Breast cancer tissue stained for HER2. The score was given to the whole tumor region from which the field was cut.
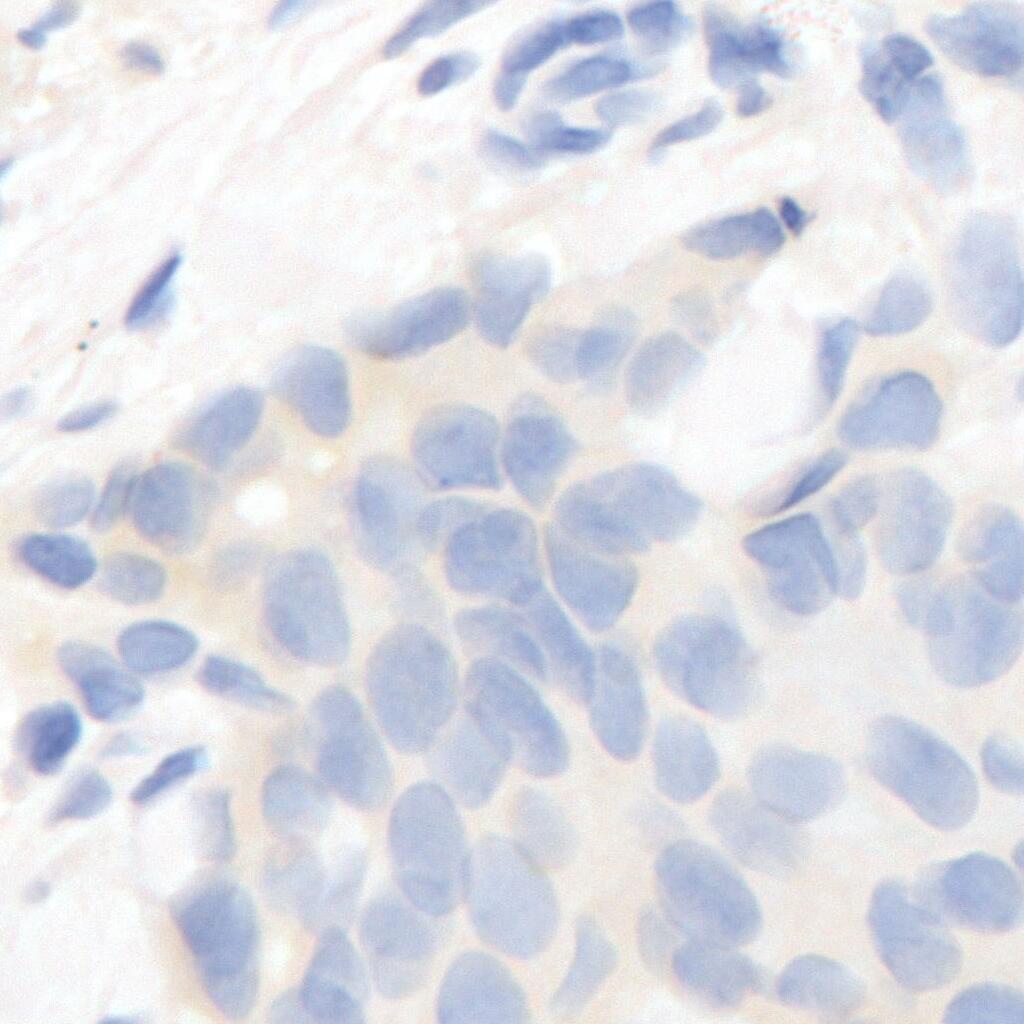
HER2 score of the region: 0, negative. A patient's HER2 score is read over the whole tumor, not one field.